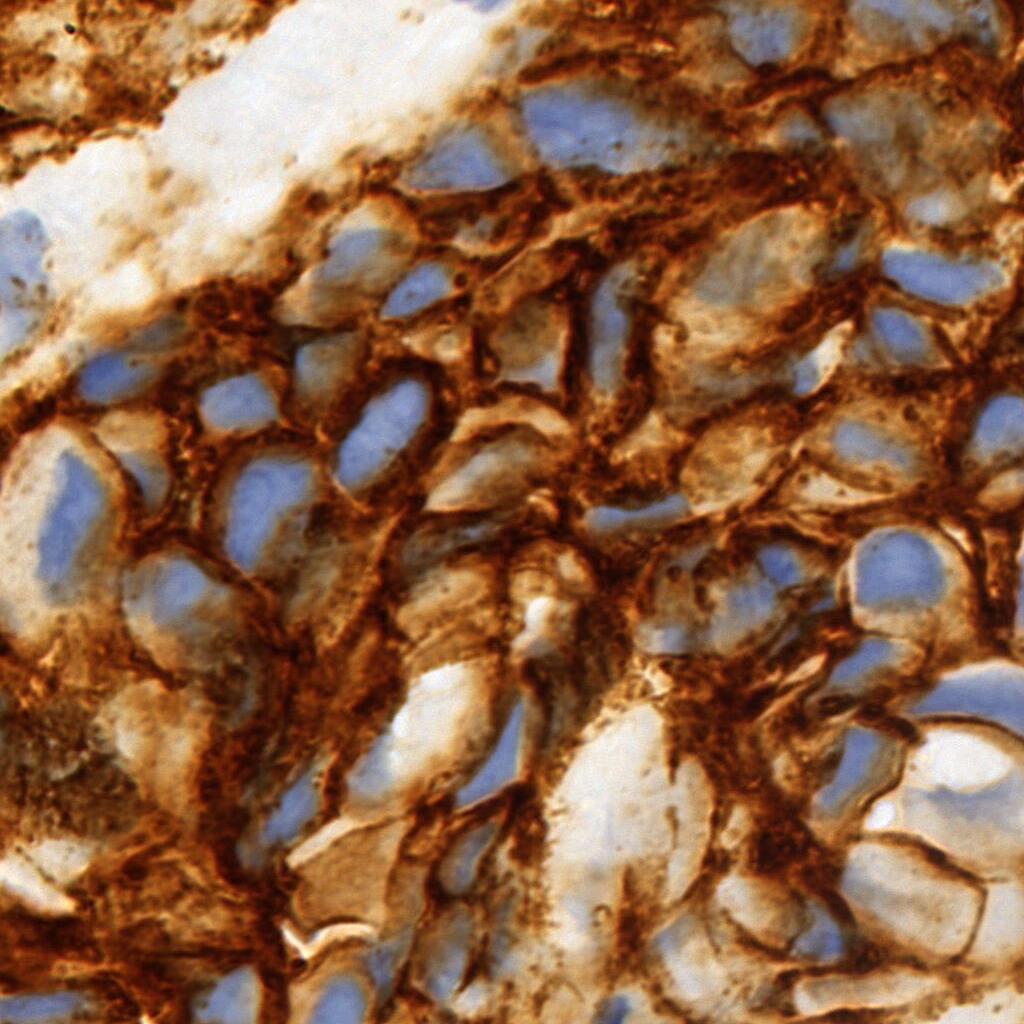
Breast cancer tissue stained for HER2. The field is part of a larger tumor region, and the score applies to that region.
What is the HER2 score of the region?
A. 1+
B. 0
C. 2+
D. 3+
D. 3+